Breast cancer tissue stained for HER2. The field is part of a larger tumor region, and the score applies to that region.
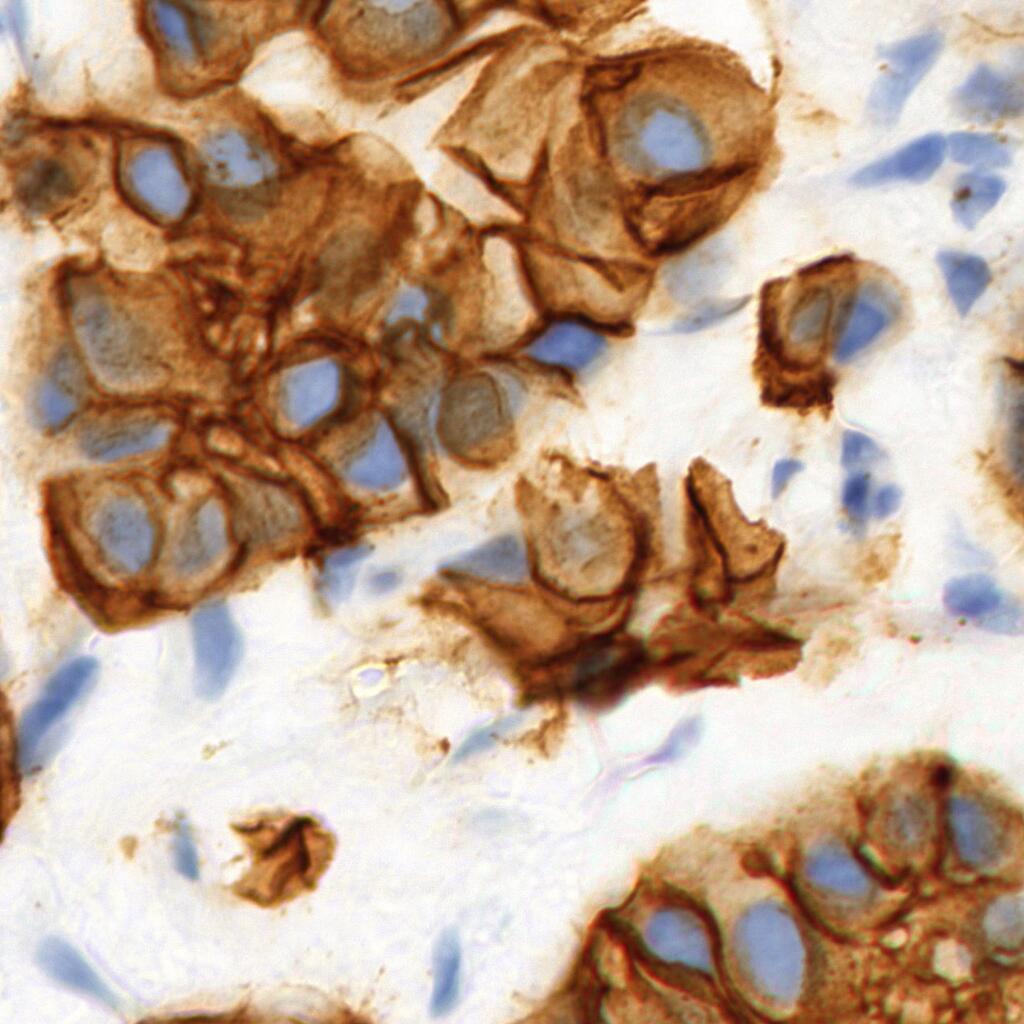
{"region_her2_score": "3+", "interpretation": "positive"}